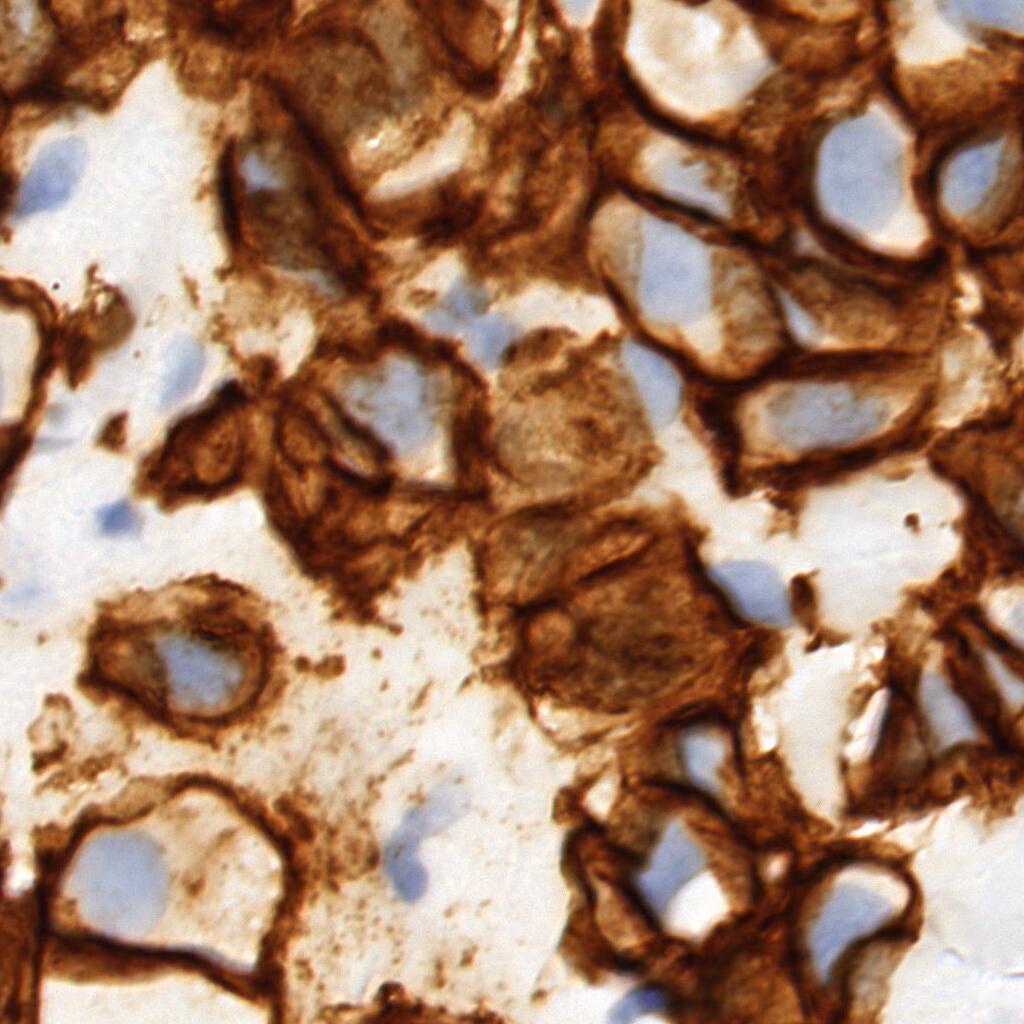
Immunostain for HER2 (ERBB2) on breast carcinoma, high-power view.
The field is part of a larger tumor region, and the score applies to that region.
HER2 score of the region: 3+ (positive).